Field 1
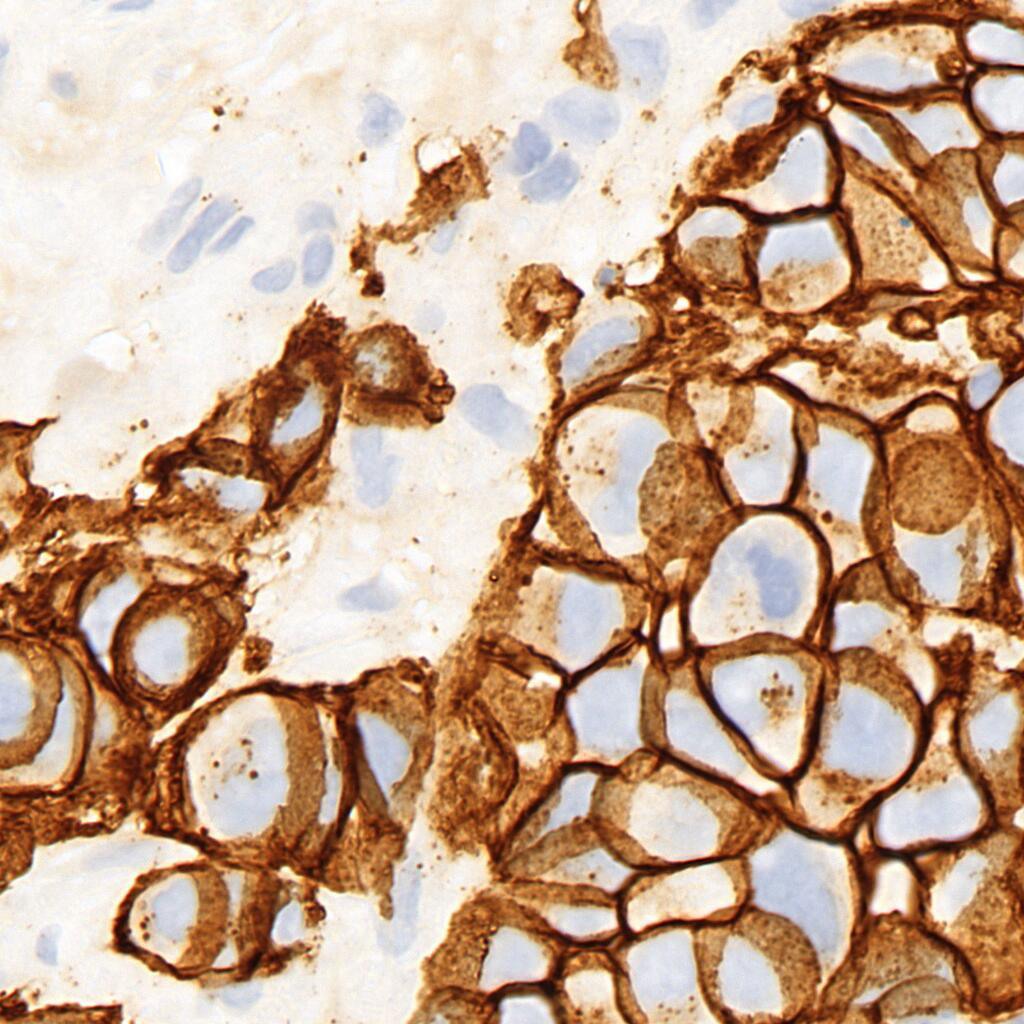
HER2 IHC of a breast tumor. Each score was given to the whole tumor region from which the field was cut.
HER2 score of the region: 3+ (positive). A patient's HER2 score is read over the whole tumor, not one field.
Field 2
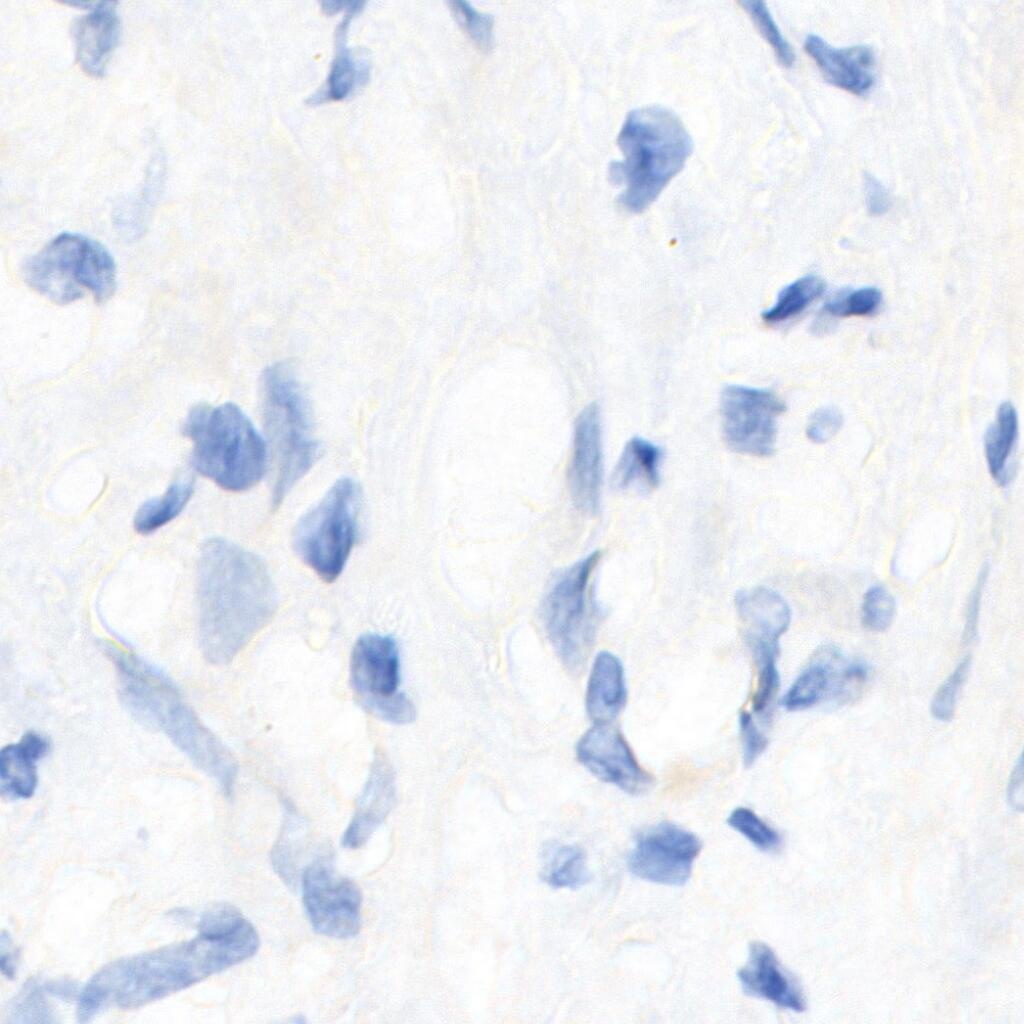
The region is negative for HER2 by immunohistochemistry (score 0).